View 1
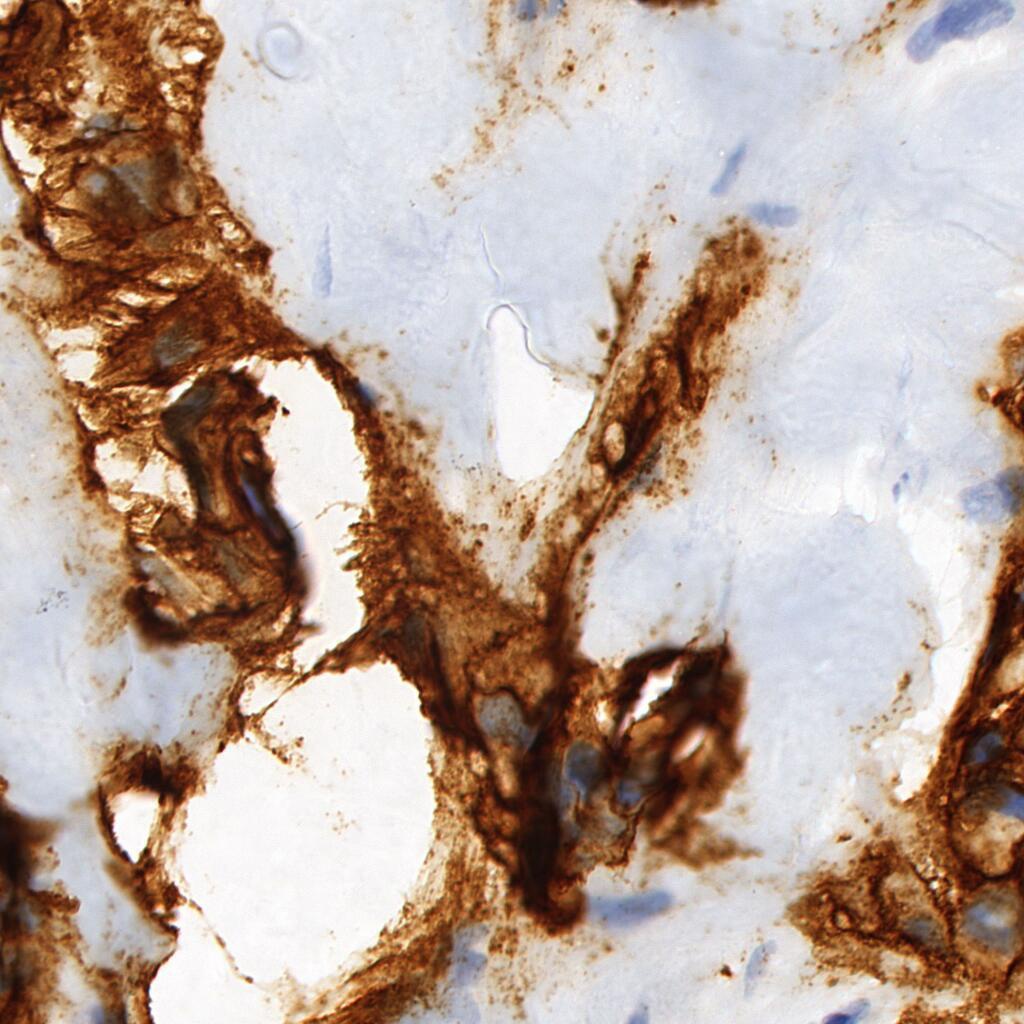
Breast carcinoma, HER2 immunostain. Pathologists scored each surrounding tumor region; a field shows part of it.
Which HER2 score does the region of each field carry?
The region is positive for HER2 by immunohistochemistry (score 3+). One field does not decide a patient's score, which is read over all tumor cells in the specimen.
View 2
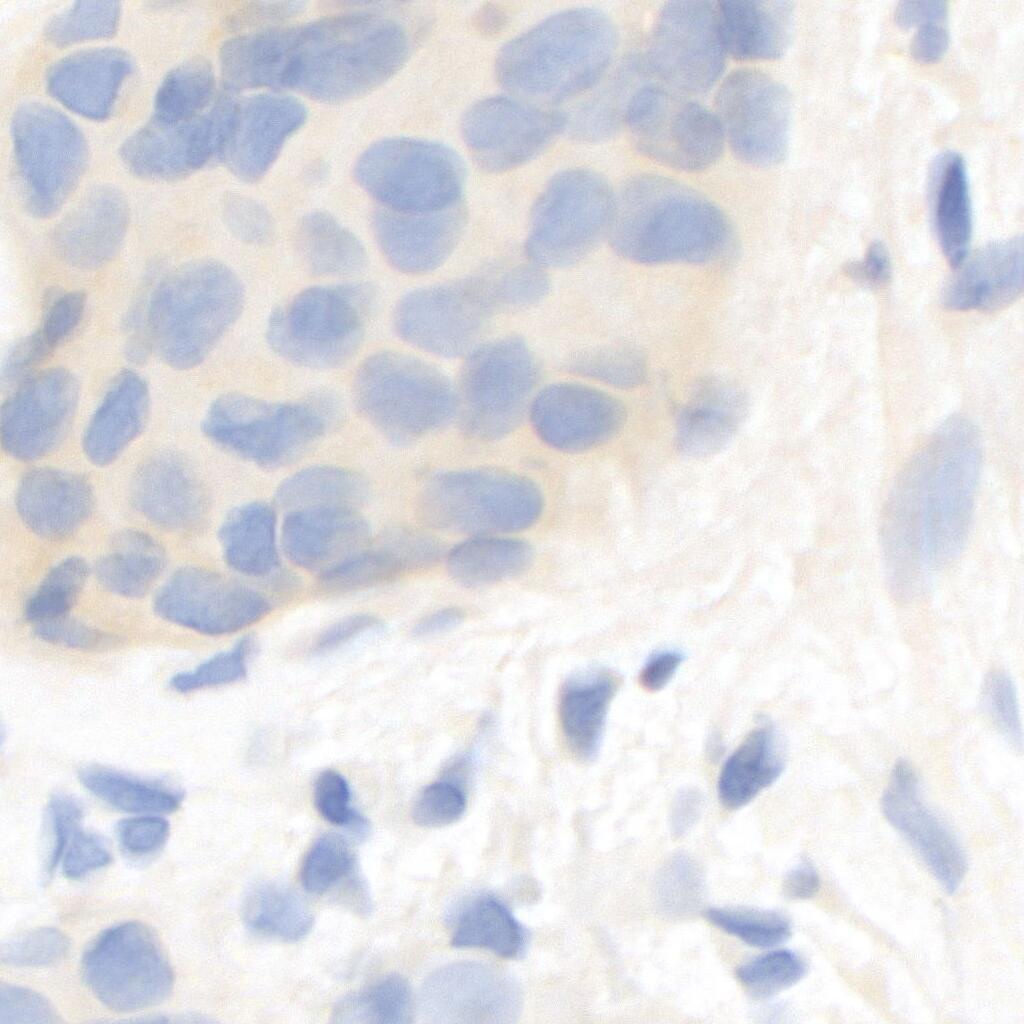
The region scores 0, which is negative.
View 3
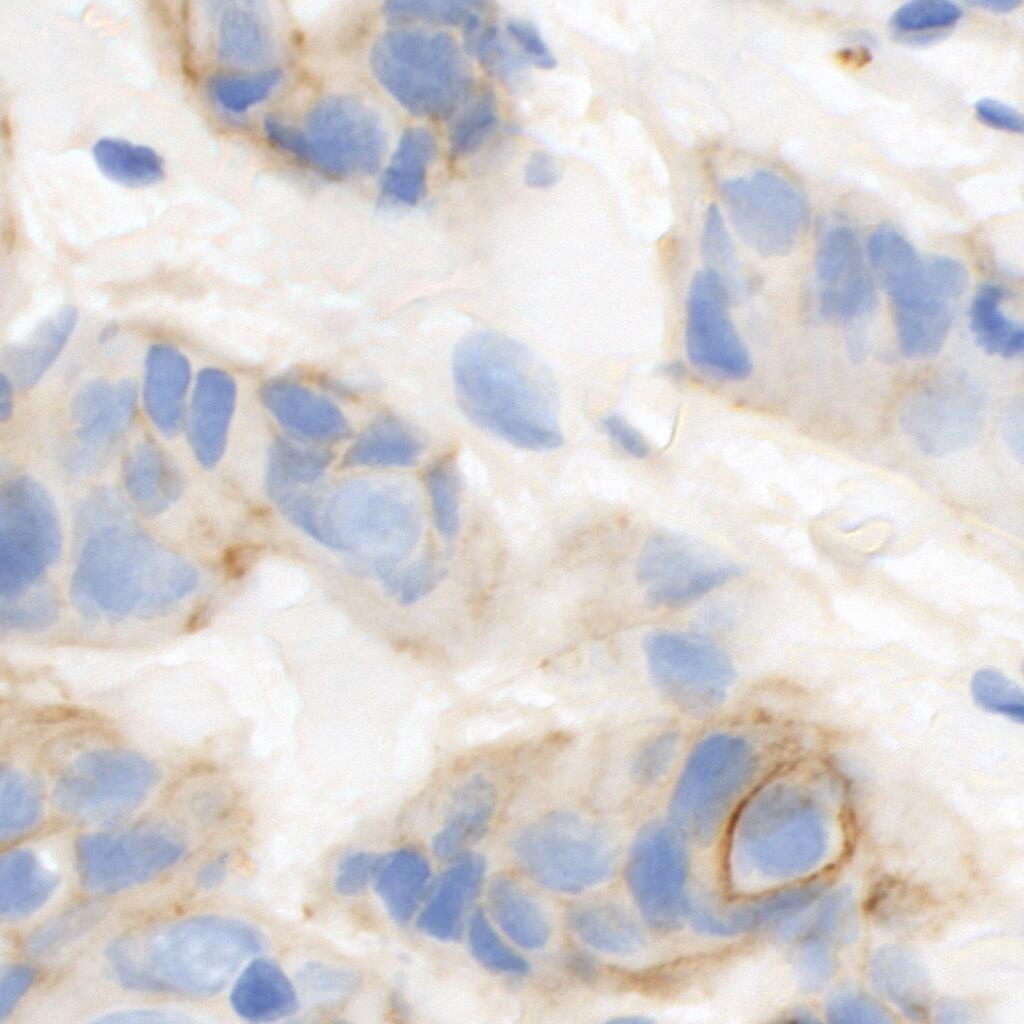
The region scores 1+, which is negative.